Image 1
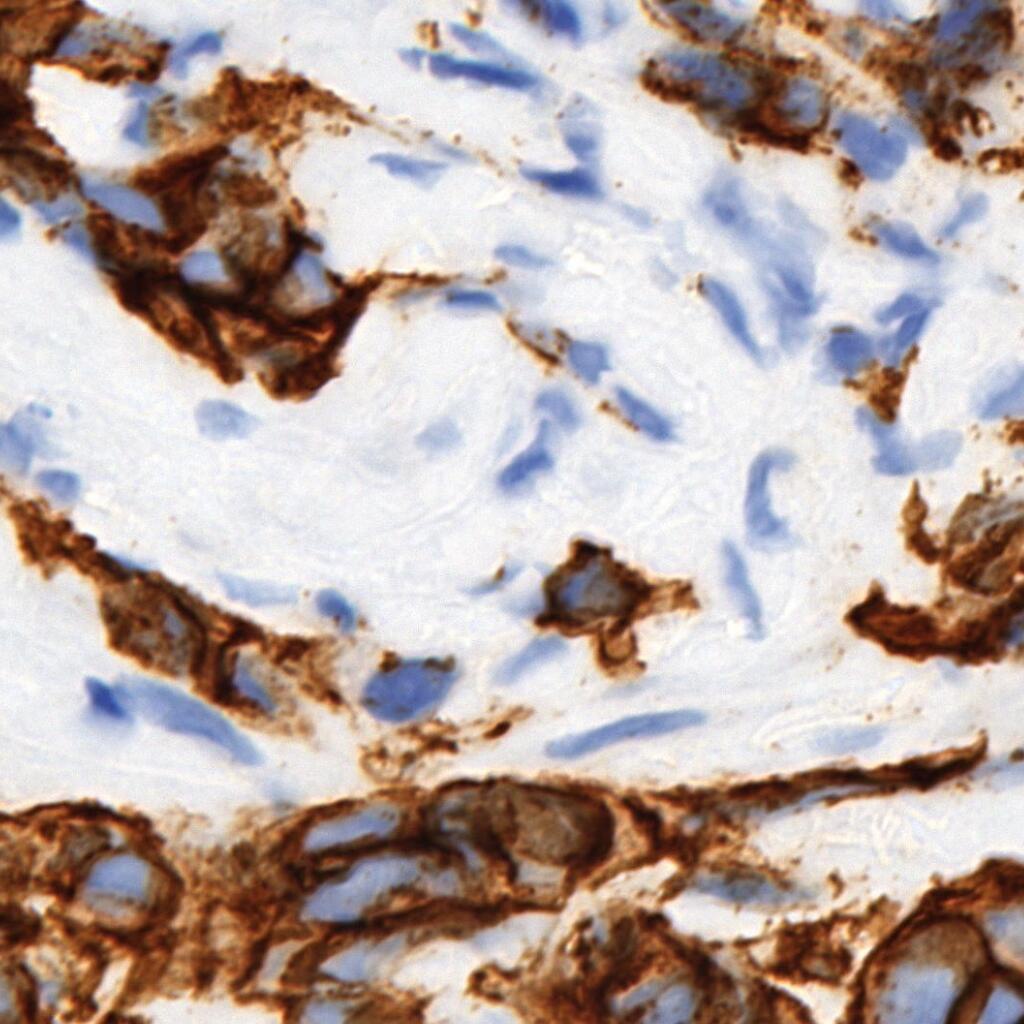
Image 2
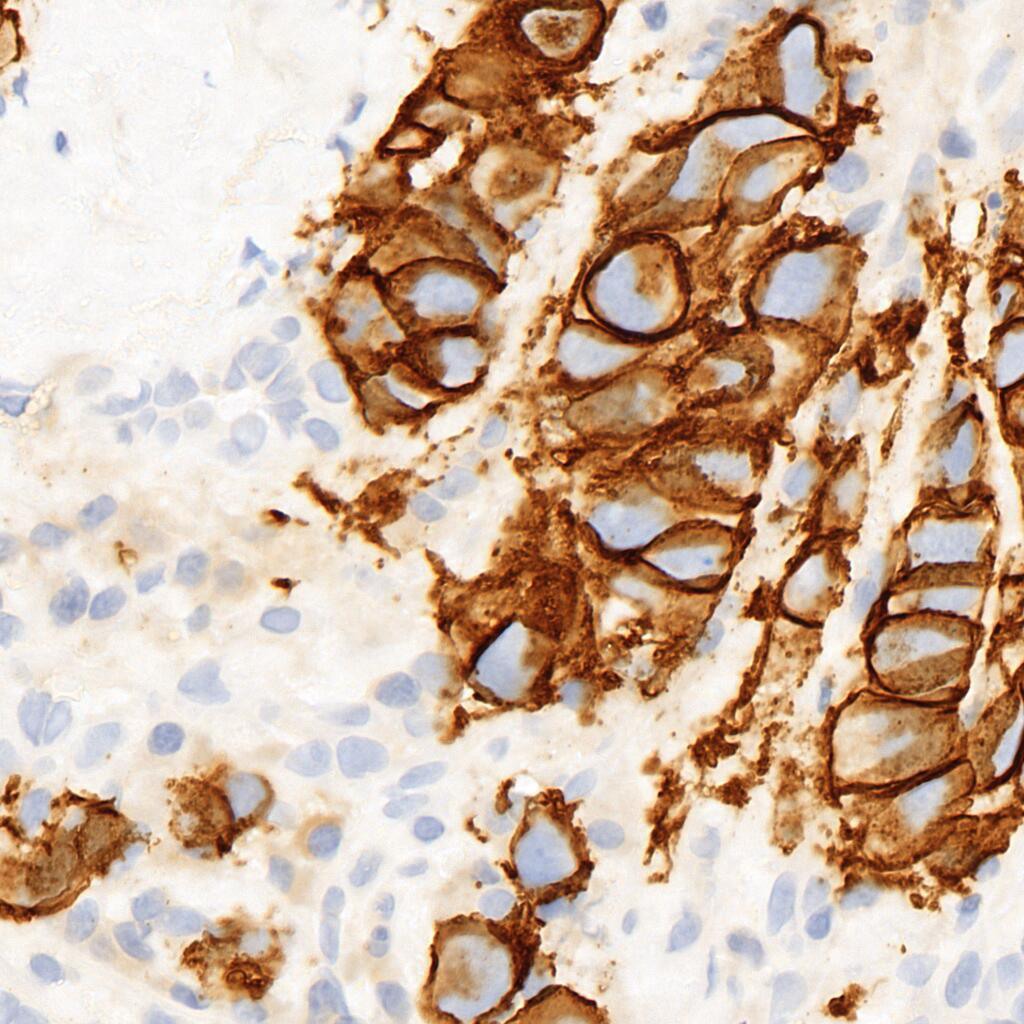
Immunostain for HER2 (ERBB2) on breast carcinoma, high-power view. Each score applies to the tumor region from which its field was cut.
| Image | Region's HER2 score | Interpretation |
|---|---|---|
| 1 | 3+ | positive |
| 2 | 3+ | positive |